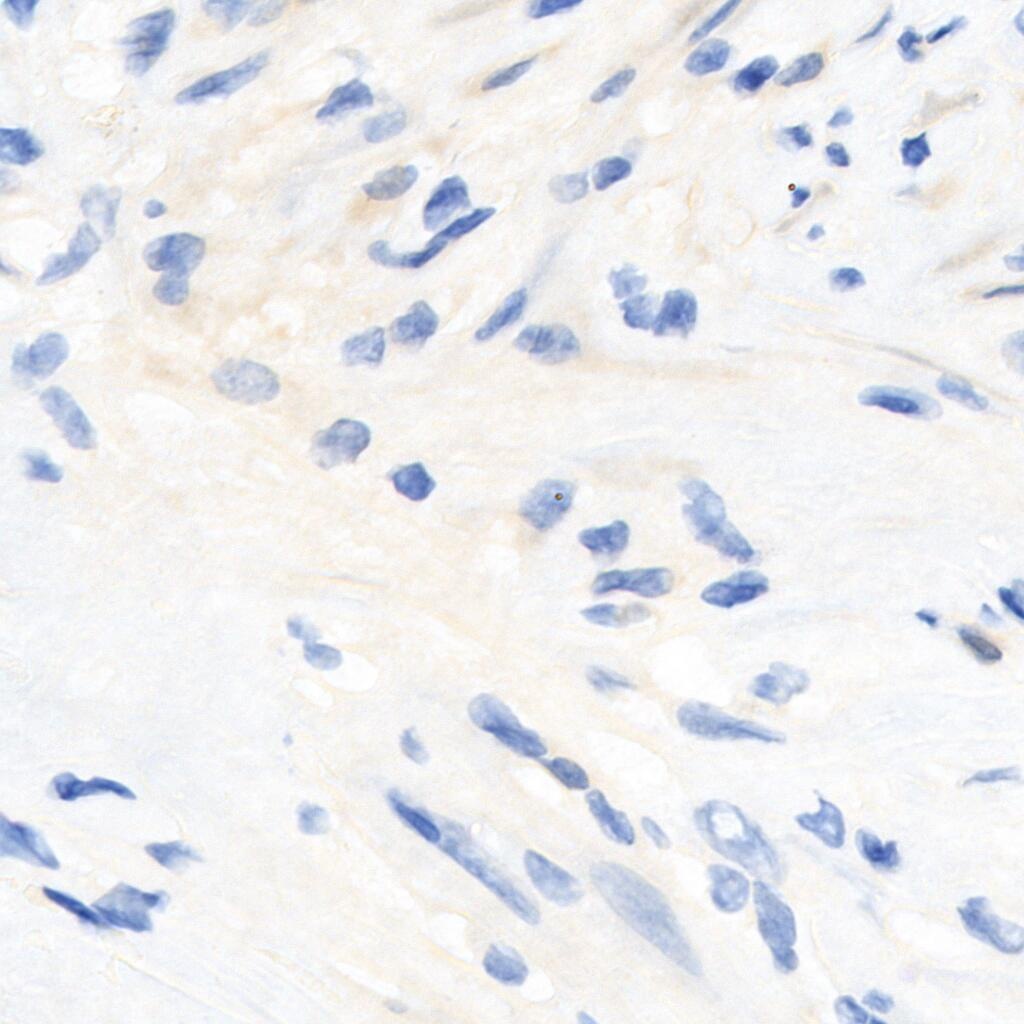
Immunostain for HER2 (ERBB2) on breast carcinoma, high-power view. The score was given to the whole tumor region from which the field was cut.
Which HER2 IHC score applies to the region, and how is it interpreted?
The region is negative for HER2 by immunohistochemistry (score 0).